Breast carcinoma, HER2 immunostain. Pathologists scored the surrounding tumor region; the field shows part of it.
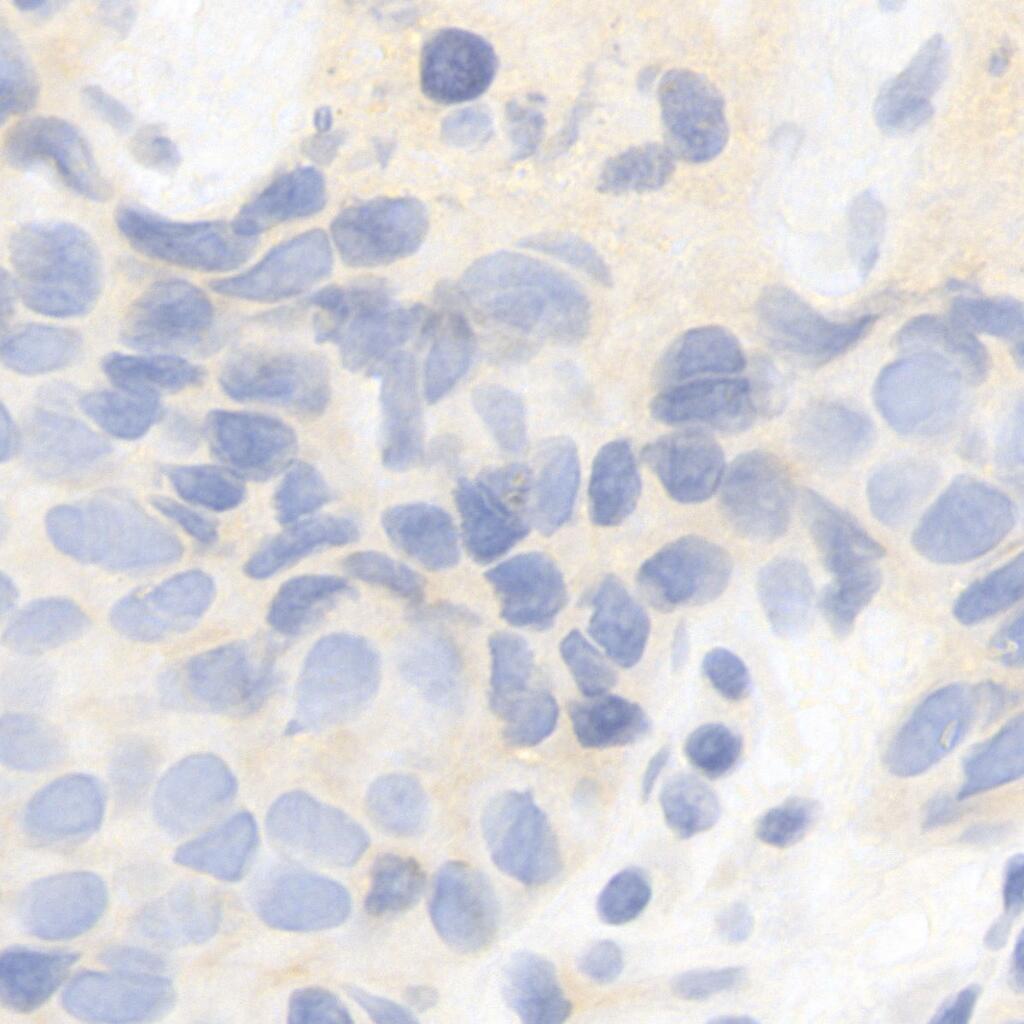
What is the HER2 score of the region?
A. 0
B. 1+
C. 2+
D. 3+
A. 0